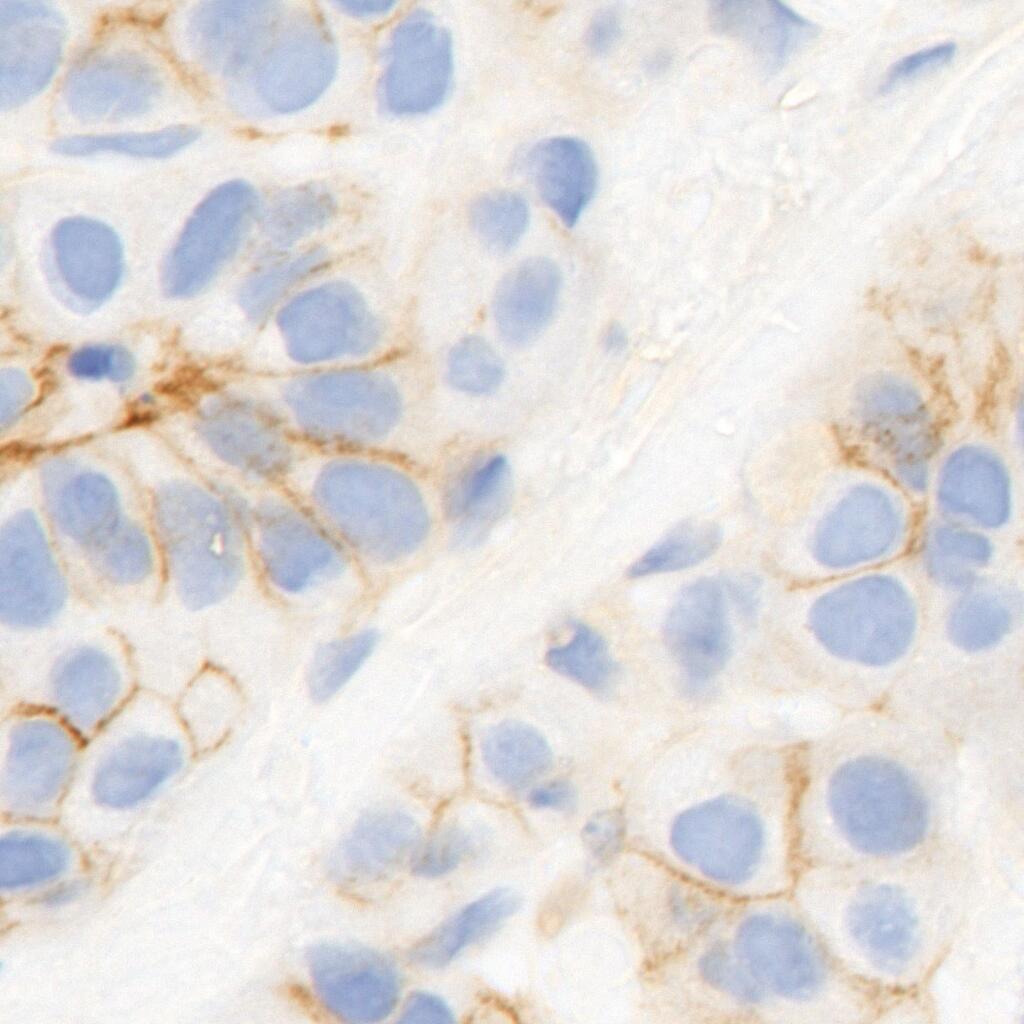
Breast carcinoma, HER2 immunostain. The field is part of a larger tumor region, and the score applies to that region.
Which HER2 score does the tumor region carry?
IHC score of the tumor region: 1+ (negative).